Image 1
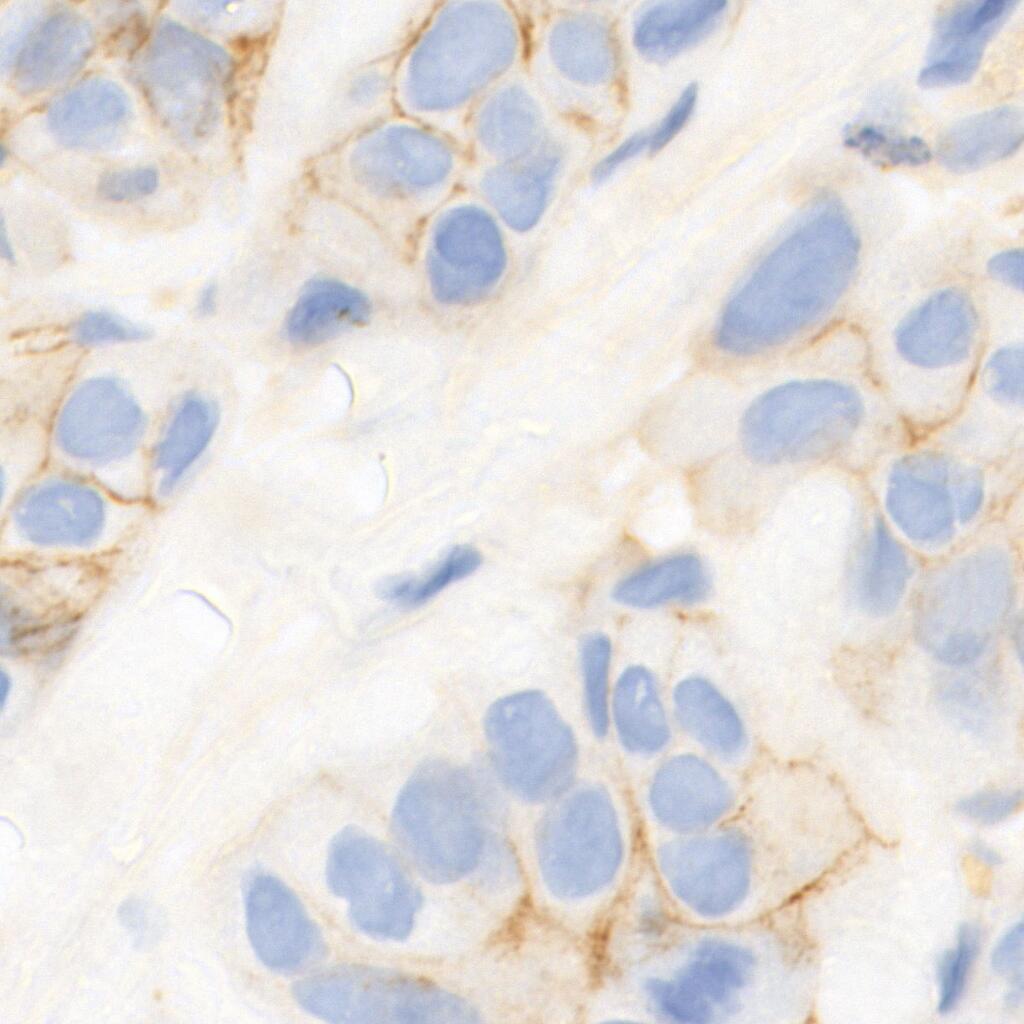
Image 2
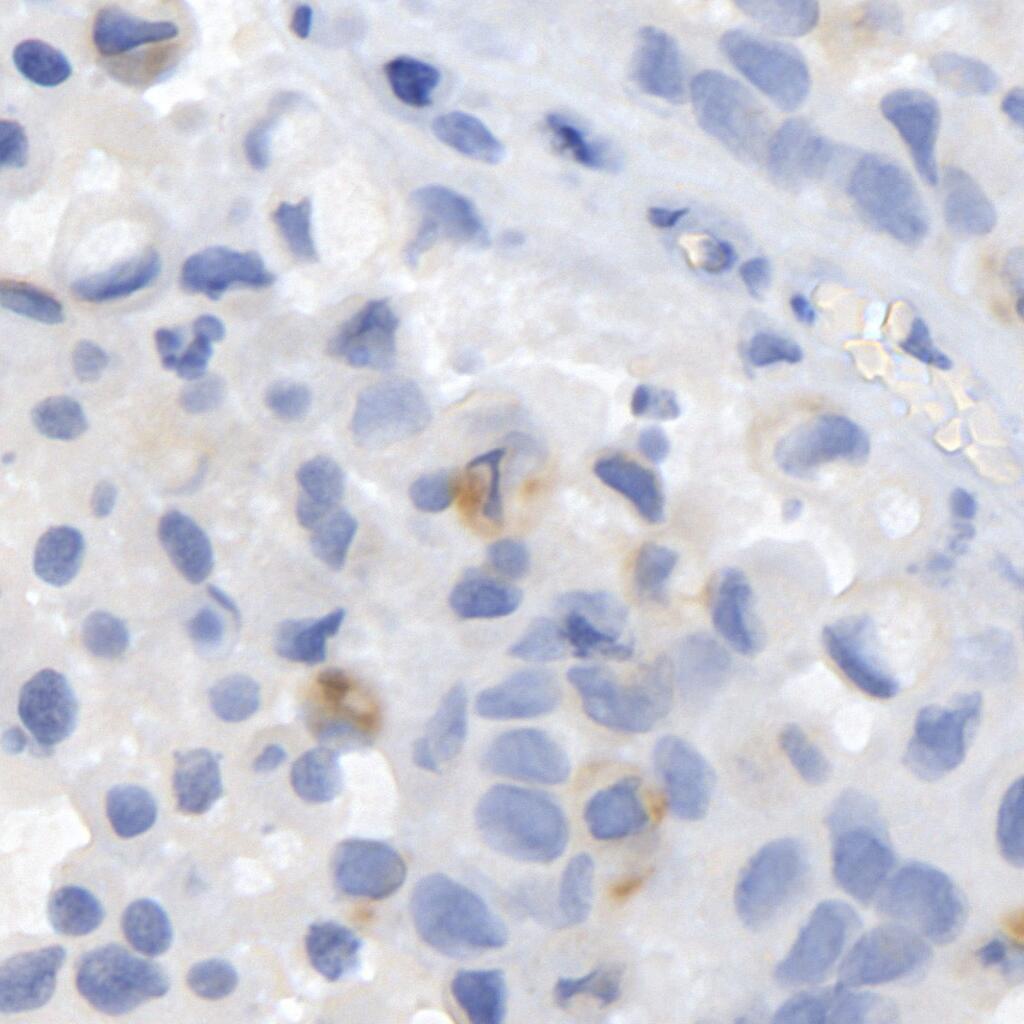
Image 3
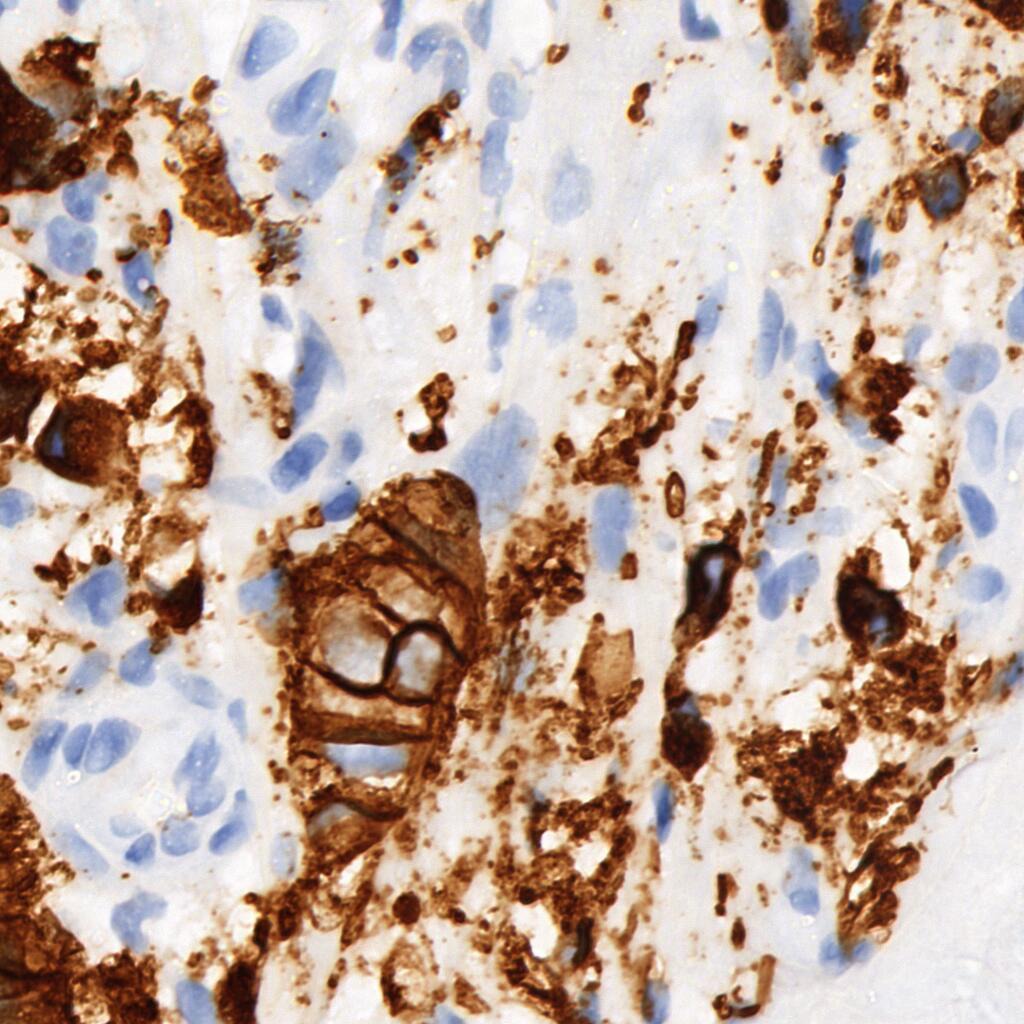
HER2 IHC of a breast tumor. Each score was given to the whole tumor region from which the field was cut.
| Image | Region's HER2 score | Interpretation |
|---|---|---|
| 1 | 1+ | negative |
| 2 | 0 | negative |
| 3 | 3+ | positive |